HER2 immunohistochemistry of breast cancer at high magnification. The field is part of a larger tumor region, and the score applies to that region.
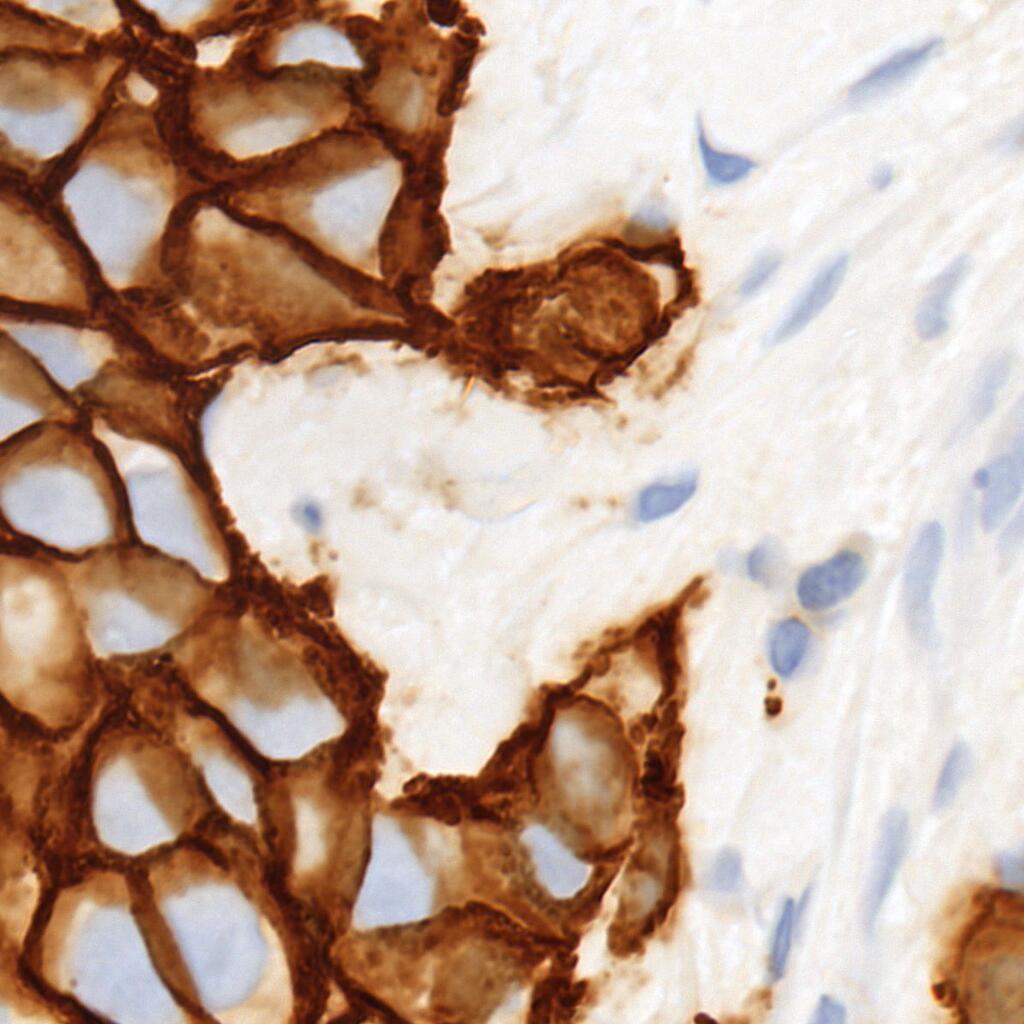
{"region_her2_score": "3+", "interpretation": "positive"}